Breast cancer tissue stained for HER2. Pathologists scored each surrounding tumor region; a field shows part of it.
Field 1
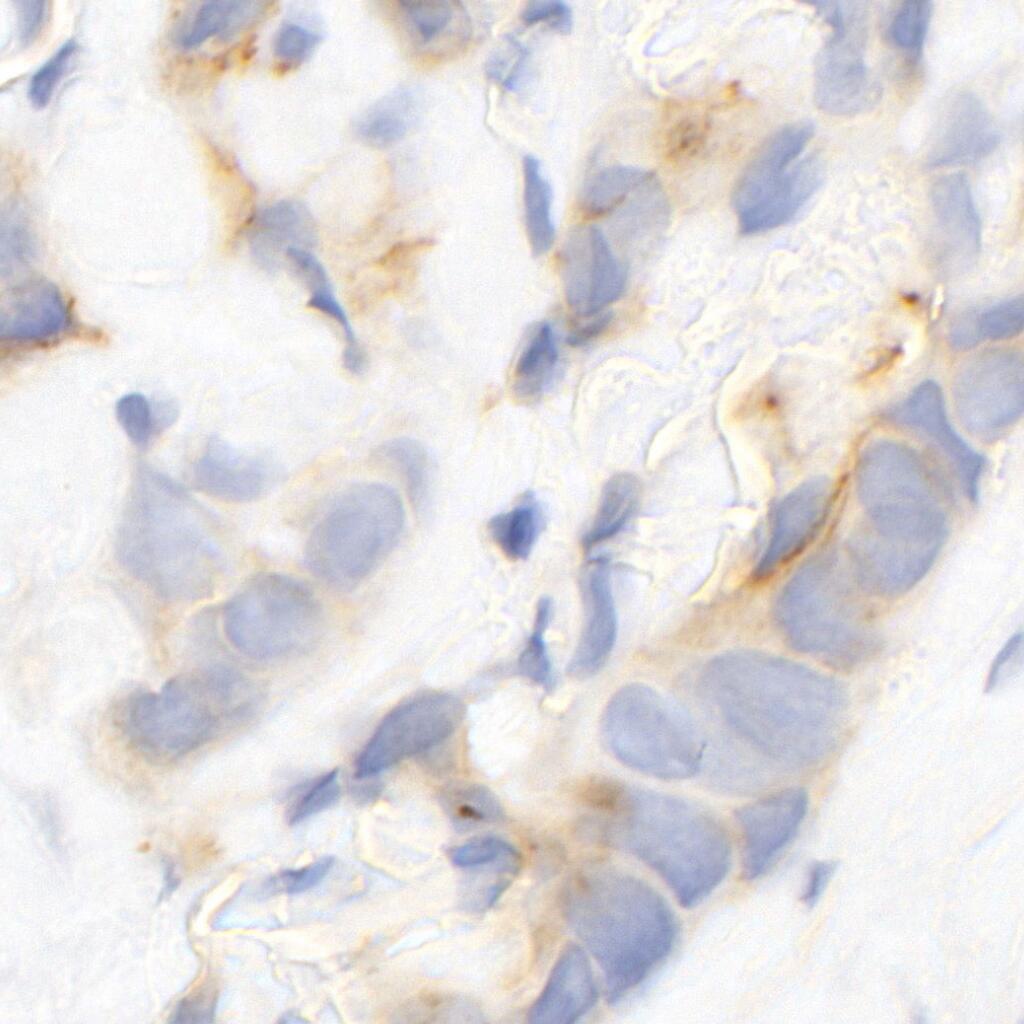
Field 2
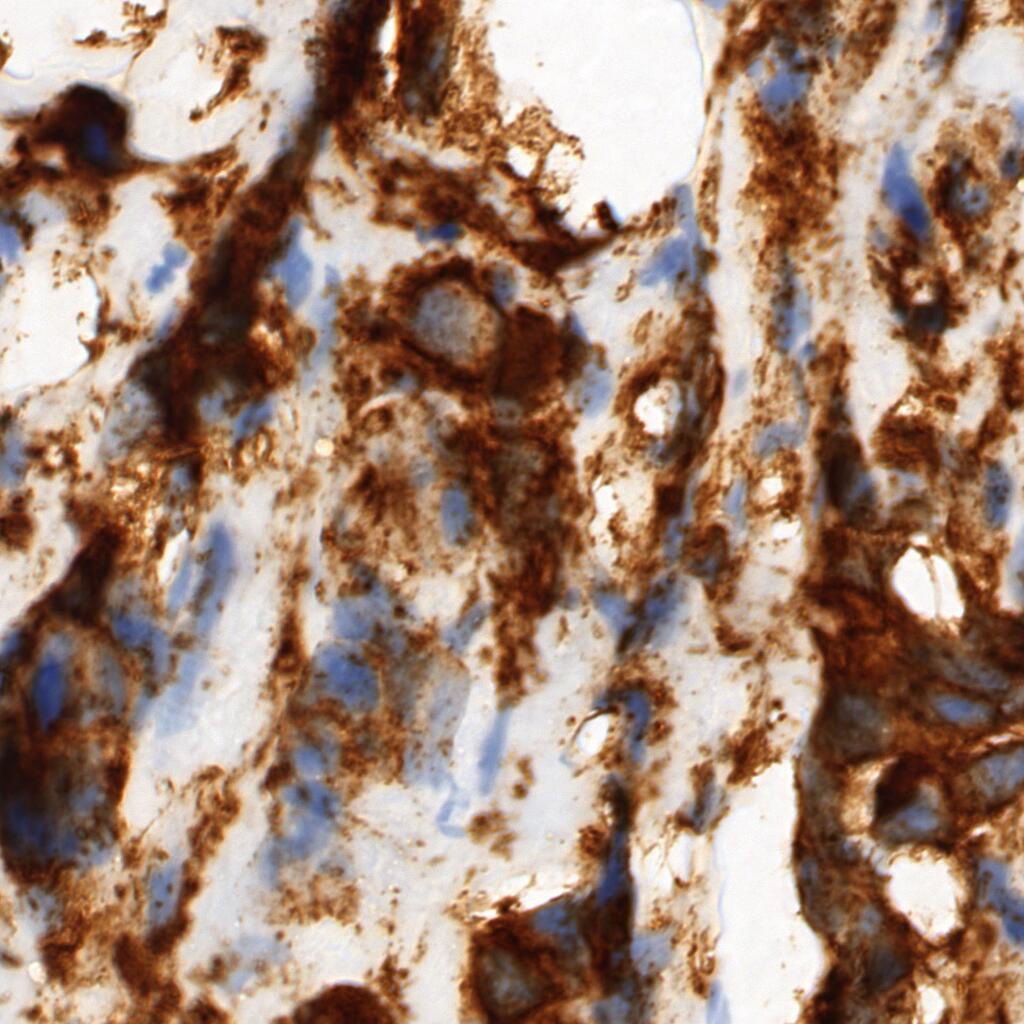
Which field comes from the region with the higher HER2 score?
The region of Field 2 (3+) scores higher than the region of Field 1 (1+).
Field 1: negative.
Field 2: positive.